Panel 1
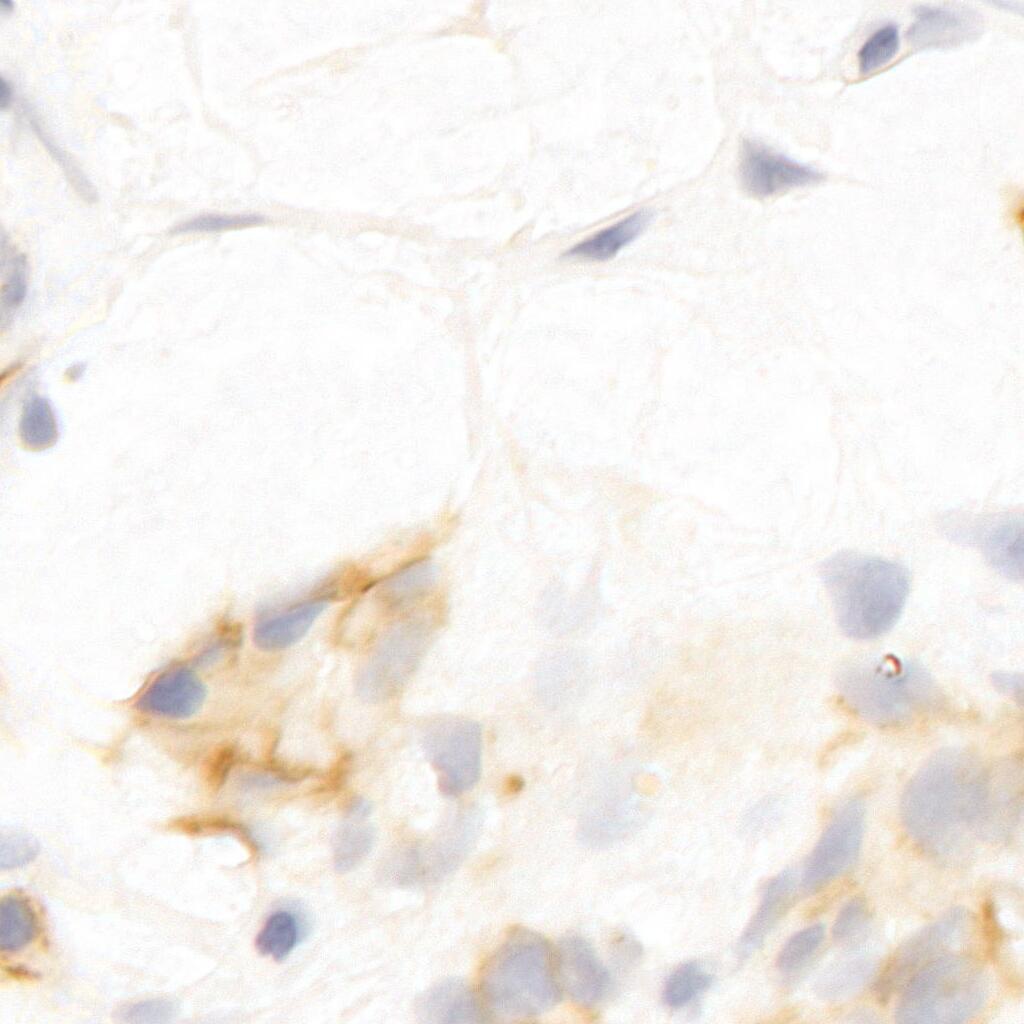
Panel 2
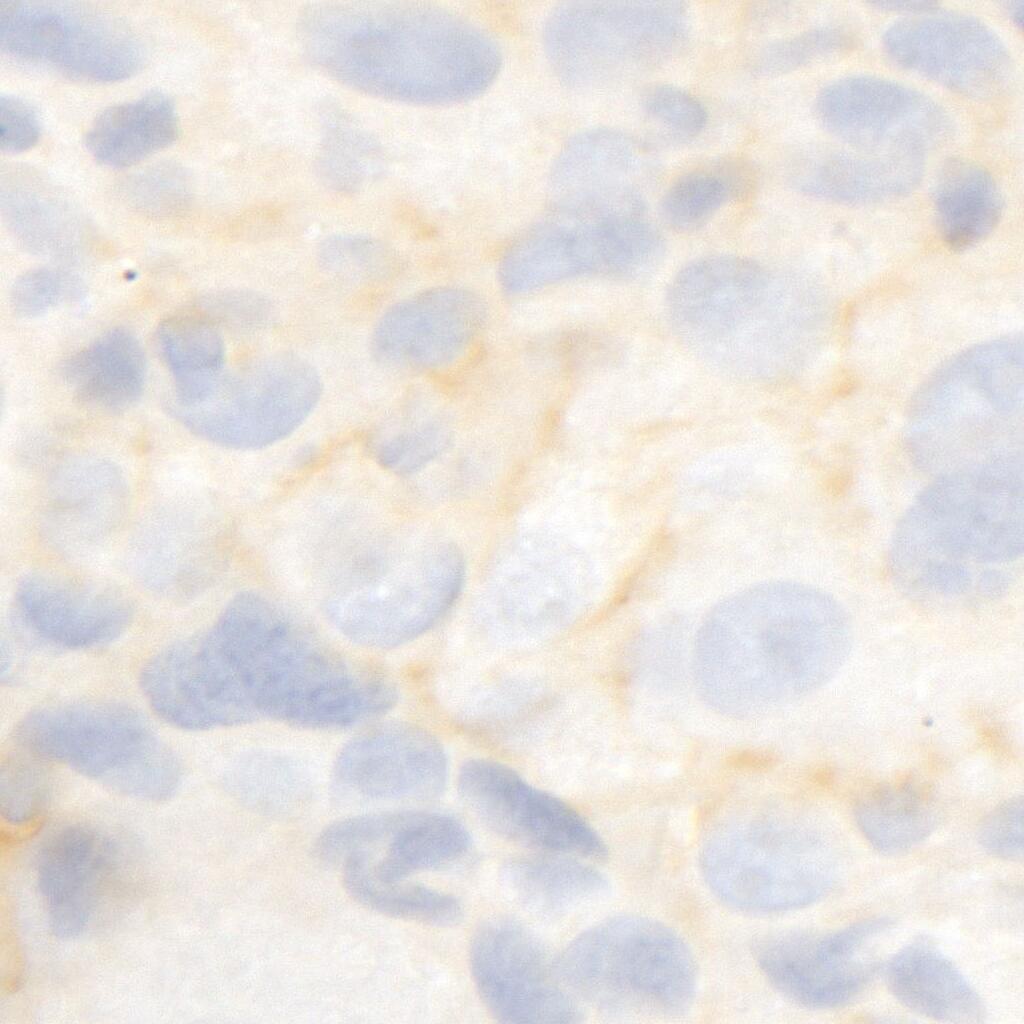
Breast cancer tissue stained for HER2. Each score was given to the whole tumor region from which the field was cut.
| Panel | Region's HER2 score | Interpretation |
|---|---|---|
| 1 | 1+ | negative |
| 2 | 1+ | negative |